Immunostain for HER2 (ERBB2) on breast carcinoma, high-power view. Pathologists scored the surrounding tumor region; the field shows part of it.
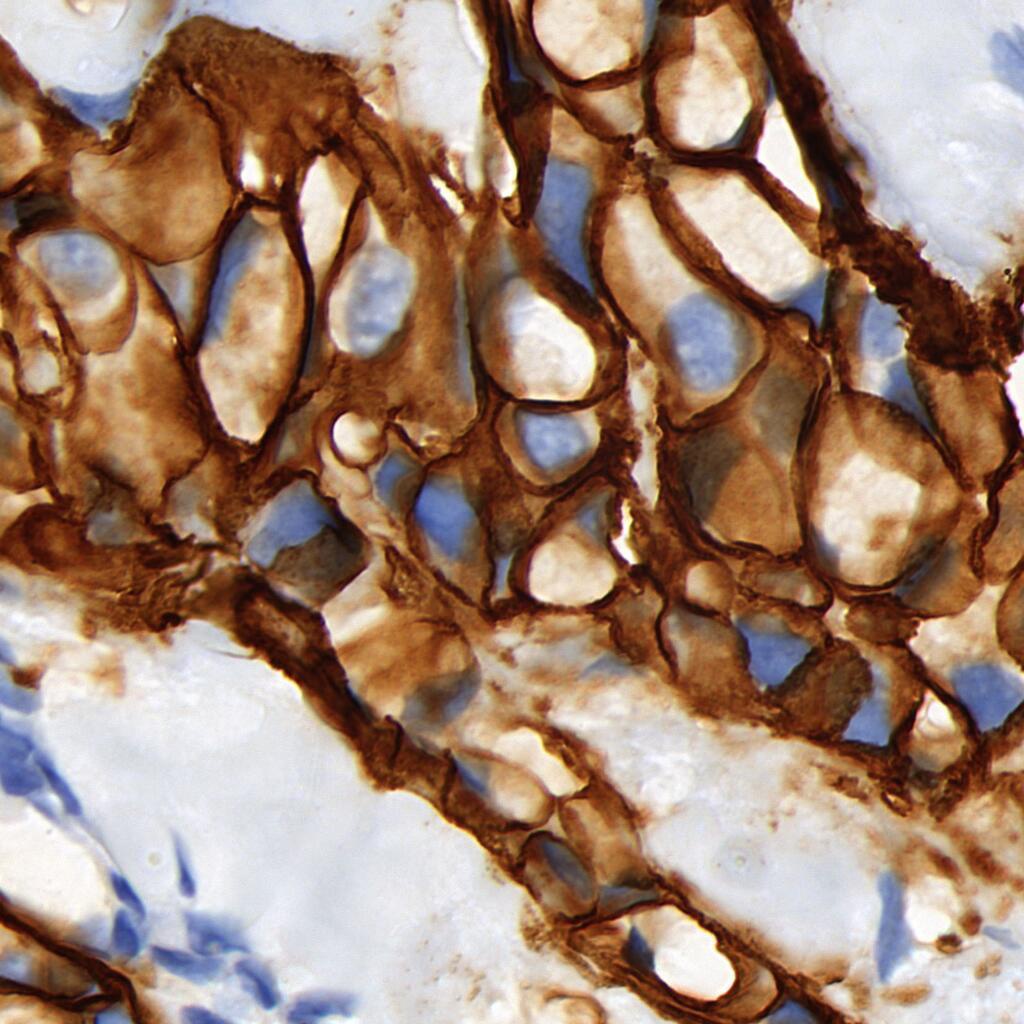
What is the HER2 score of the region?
The region scores 3+, a score defined as strong, complete circumferential membrane staining in more than 10% of tumor cells. The result is positive. A patient's HER2 score is read over the whole tumor, not one field.